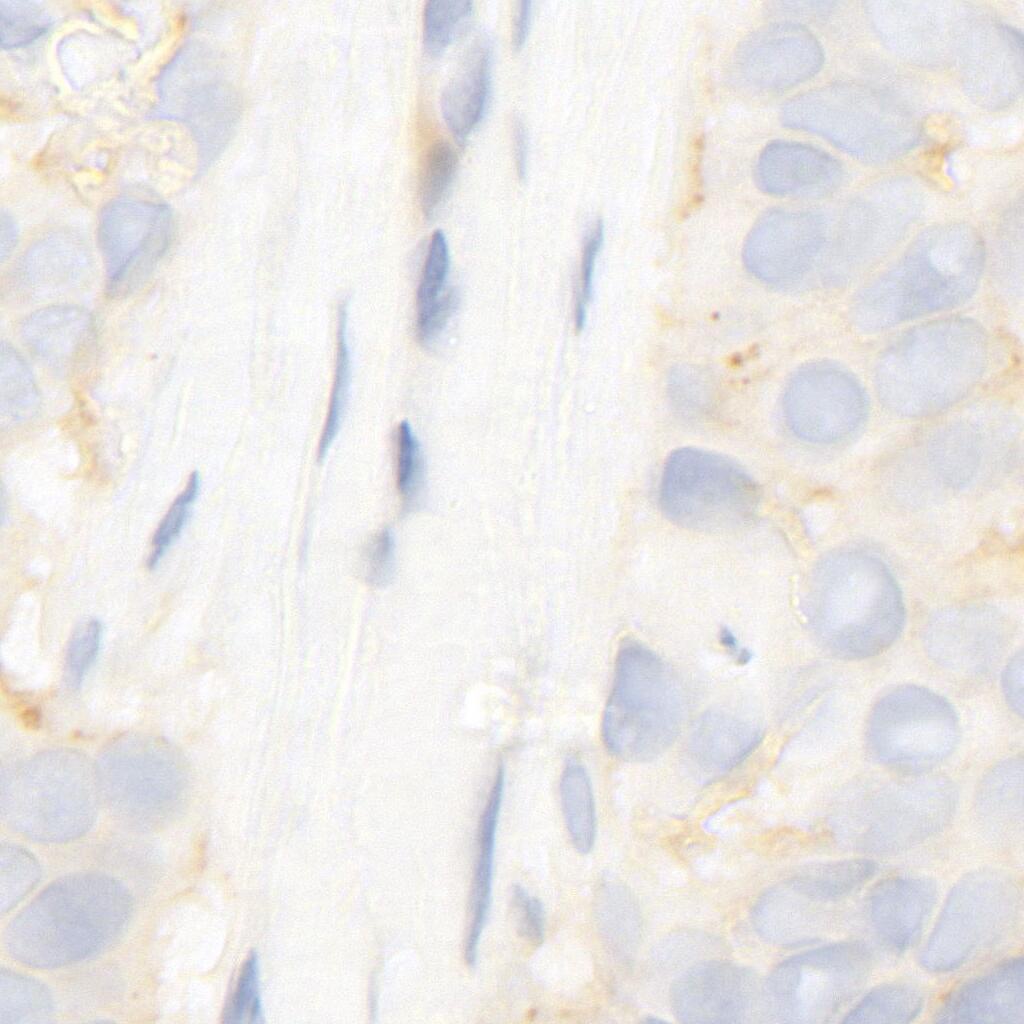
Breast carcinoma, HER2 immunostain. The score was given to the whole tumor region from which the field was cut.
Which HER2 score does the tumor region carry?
HER2 score of the region: 0, negative.